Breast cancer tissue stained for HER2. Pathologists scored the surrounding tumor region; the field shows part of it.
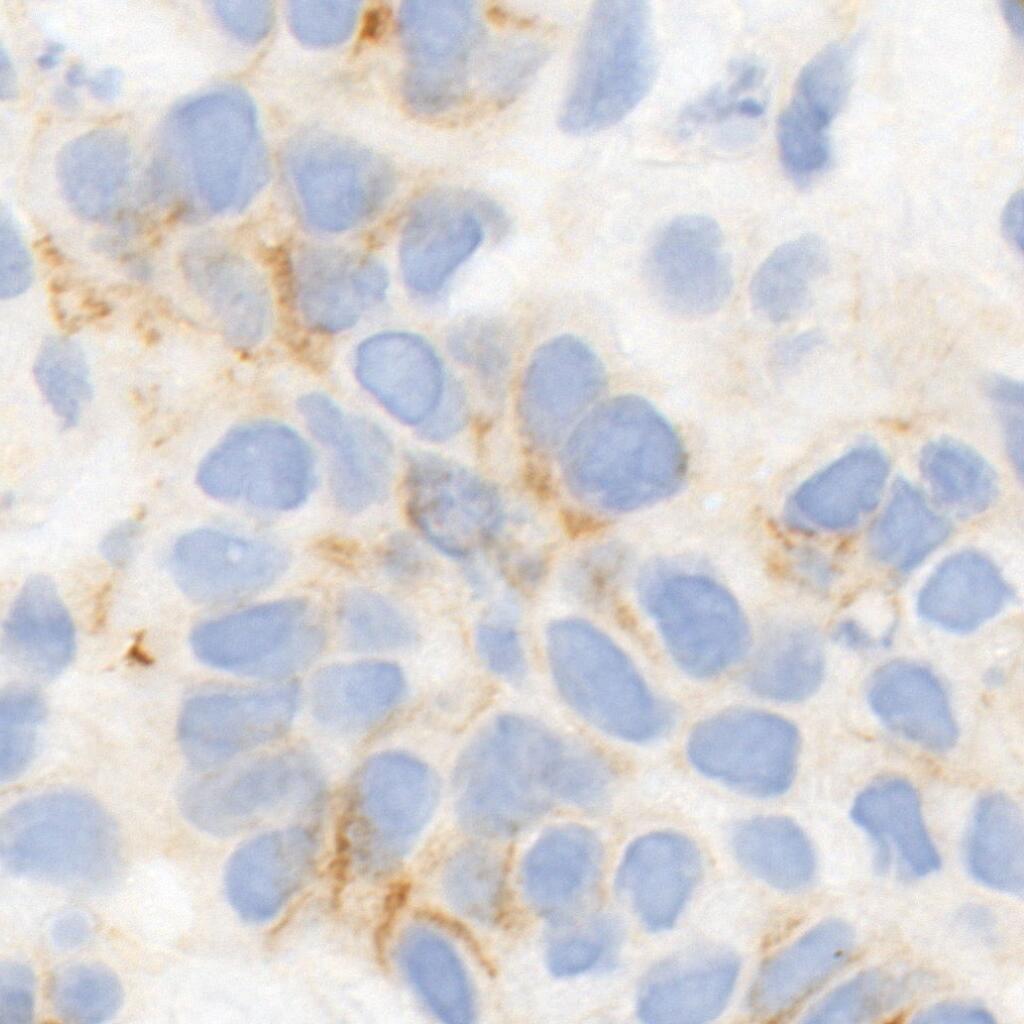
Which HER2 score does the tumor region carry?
HER2 score of the region: 1+, negative. This score means faint or weak, incomplete membrane staining. One field does not decide a patient's score, which is read over all tumor cells in the specimen.